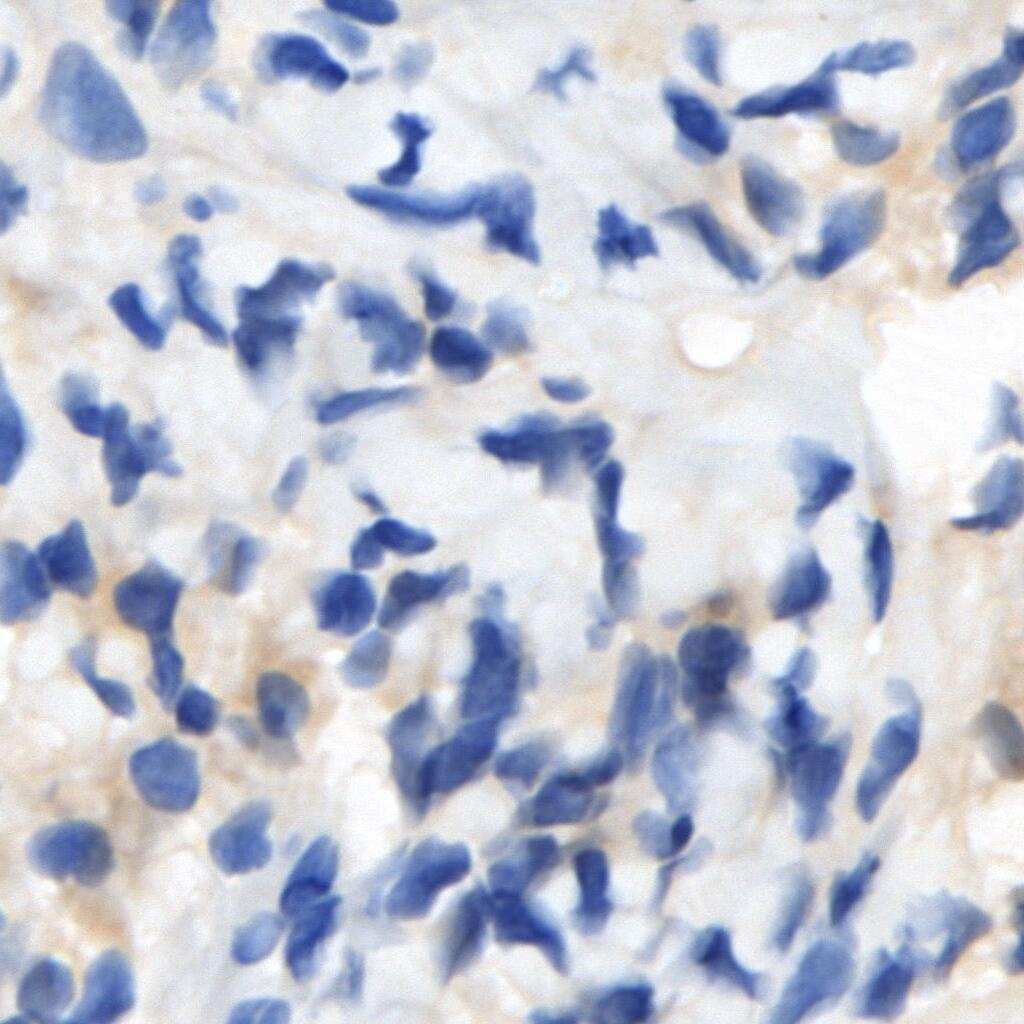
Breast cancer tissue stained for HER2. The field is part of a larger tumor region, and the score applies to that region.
IHC score of the tumor region: 0 (negative).